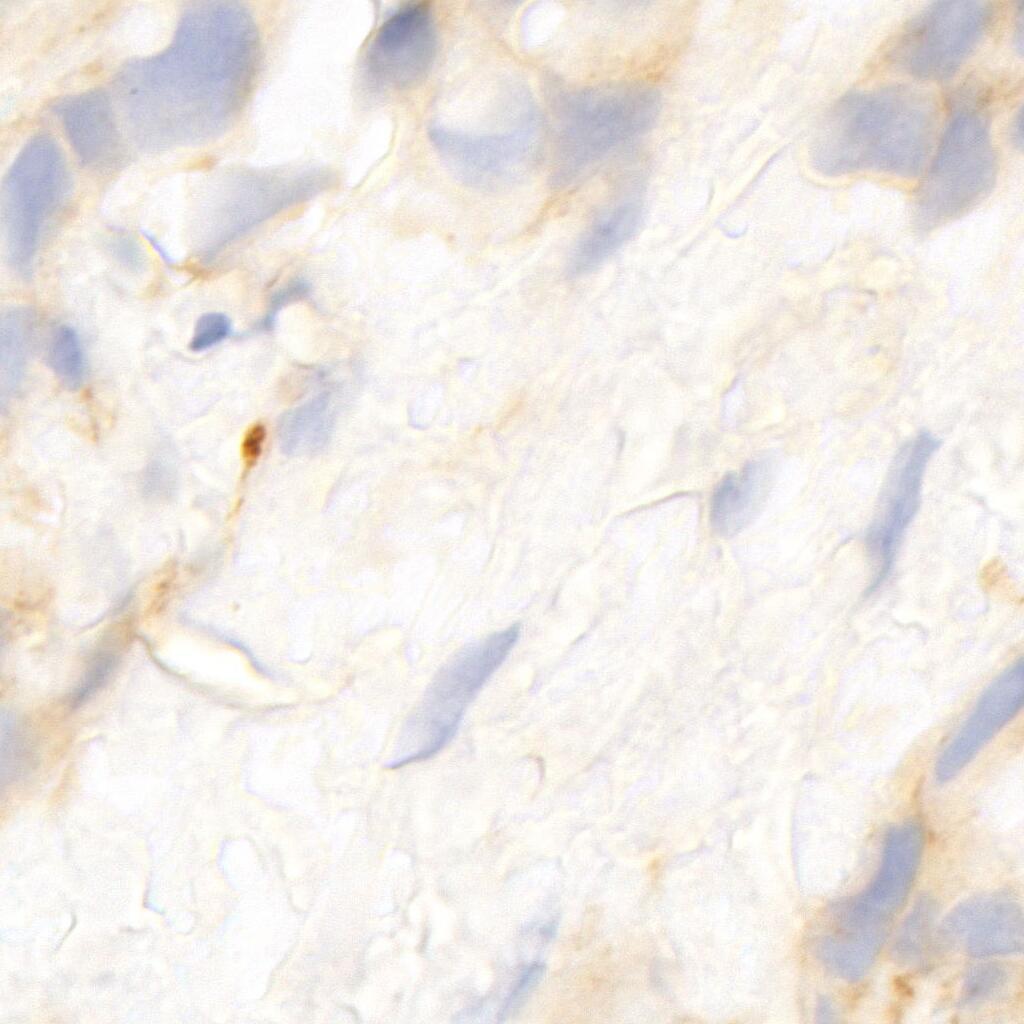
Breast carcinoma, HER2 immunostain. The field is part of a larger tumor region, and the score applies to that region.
The region scores 1+, which is negative.